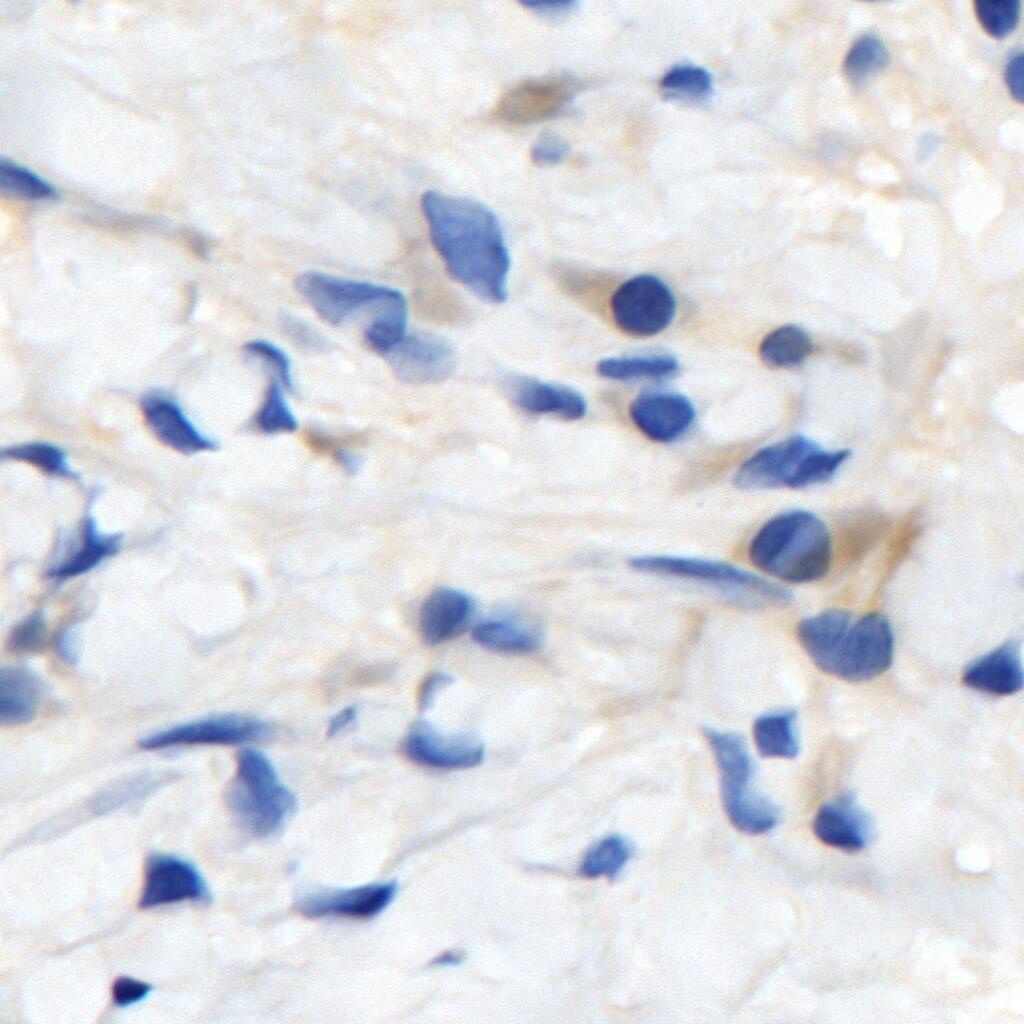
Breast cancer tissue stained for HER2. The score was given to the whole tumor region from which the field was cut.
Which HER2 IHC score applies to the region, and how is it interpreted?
HER2 score of the region: 0, negative.